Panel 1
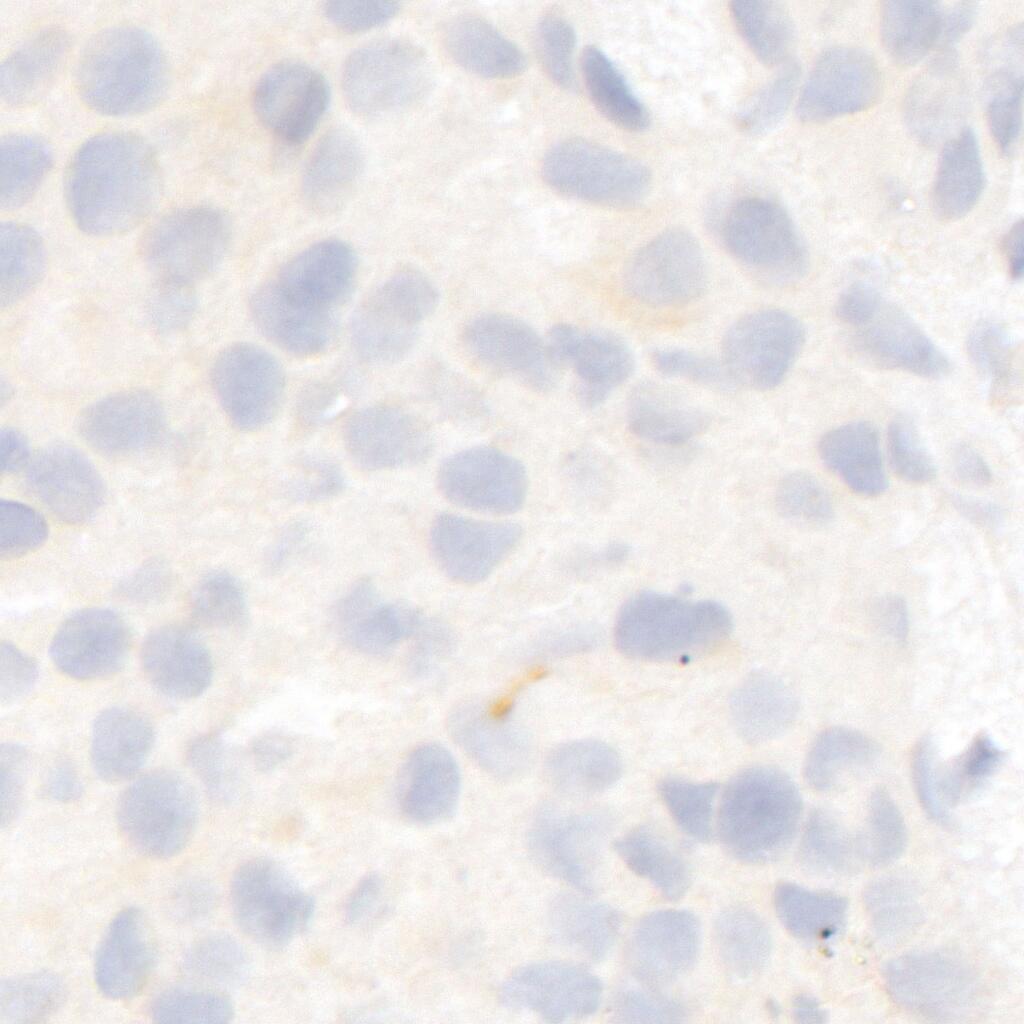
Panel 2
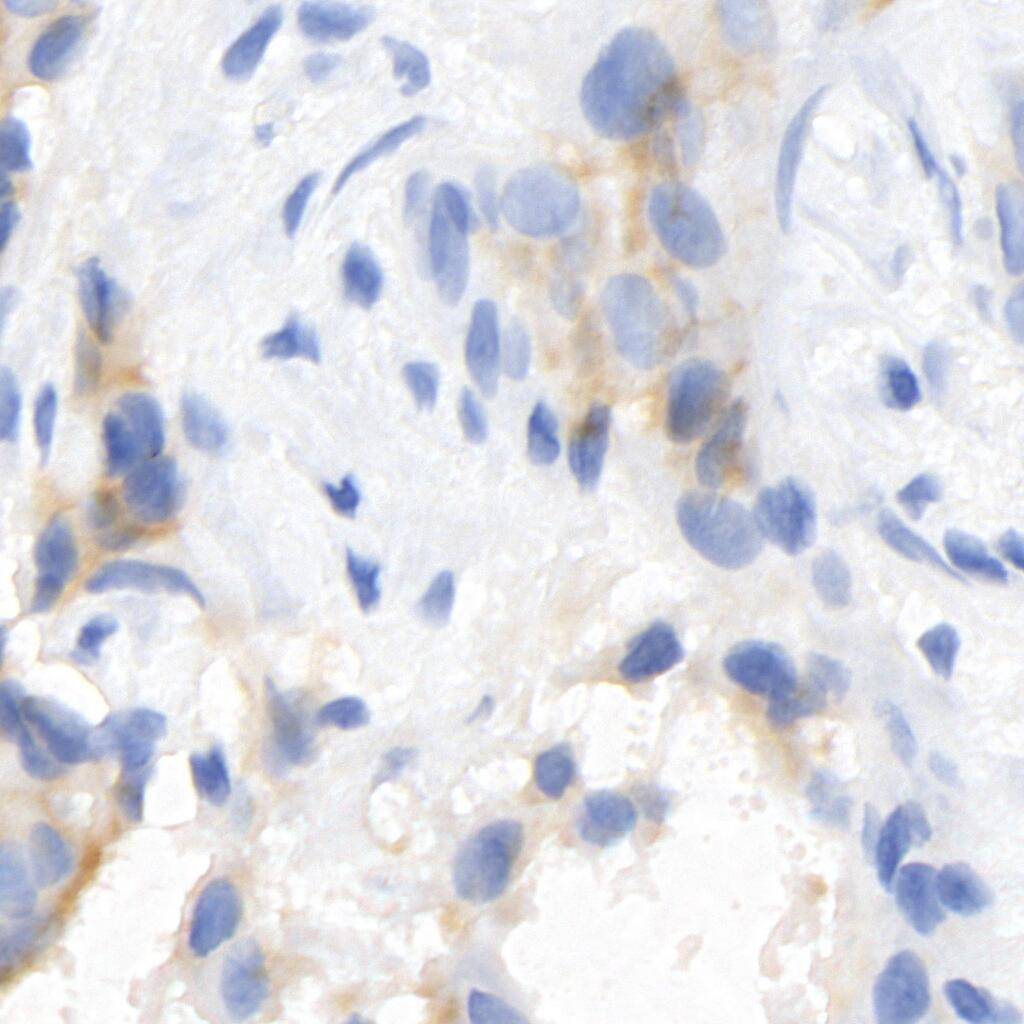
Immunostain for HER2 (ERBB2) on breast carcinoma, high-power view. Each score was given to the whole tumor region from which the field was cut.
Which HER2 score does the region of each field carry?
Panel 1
HER2 score of the region: 0 (negative).
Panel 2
The region is negative for HER2 by immunohistochemistry (score 1+).